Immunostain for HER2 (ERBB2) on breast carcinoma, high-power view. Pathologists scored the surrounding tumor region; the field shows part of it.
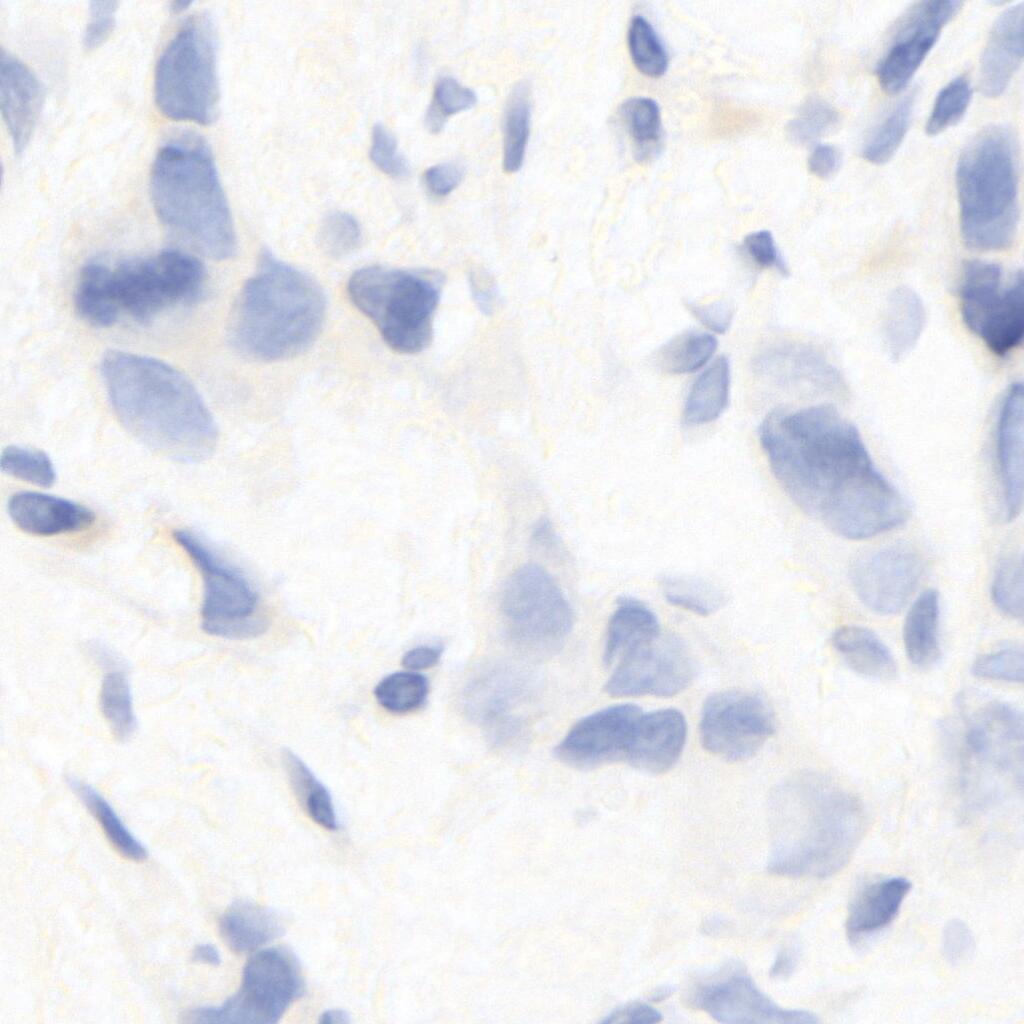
The region scores 0, which is negative. A patient's HER2 score is read over the whole tumor, not one field.